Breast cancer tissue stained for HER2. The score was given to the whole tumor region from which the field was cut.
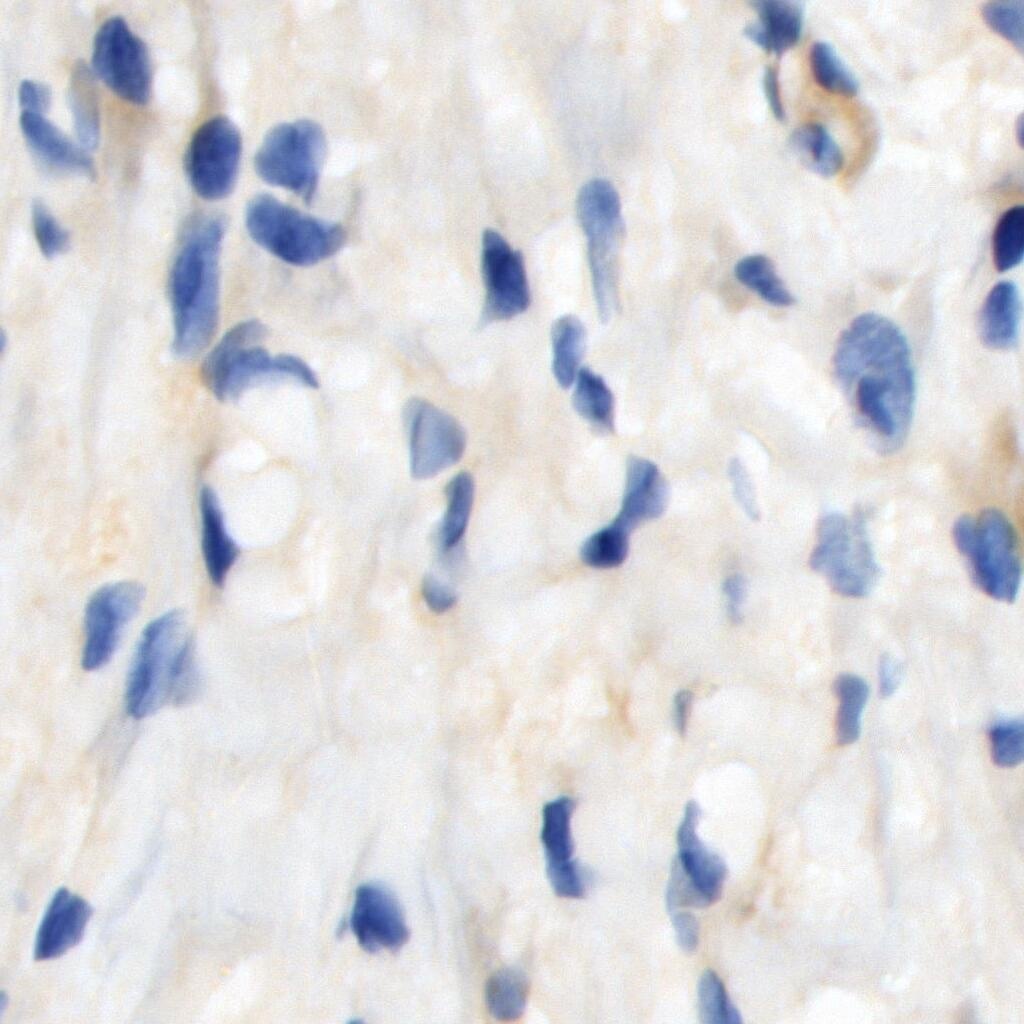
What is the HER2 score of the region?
The region scores 0, which is negative.